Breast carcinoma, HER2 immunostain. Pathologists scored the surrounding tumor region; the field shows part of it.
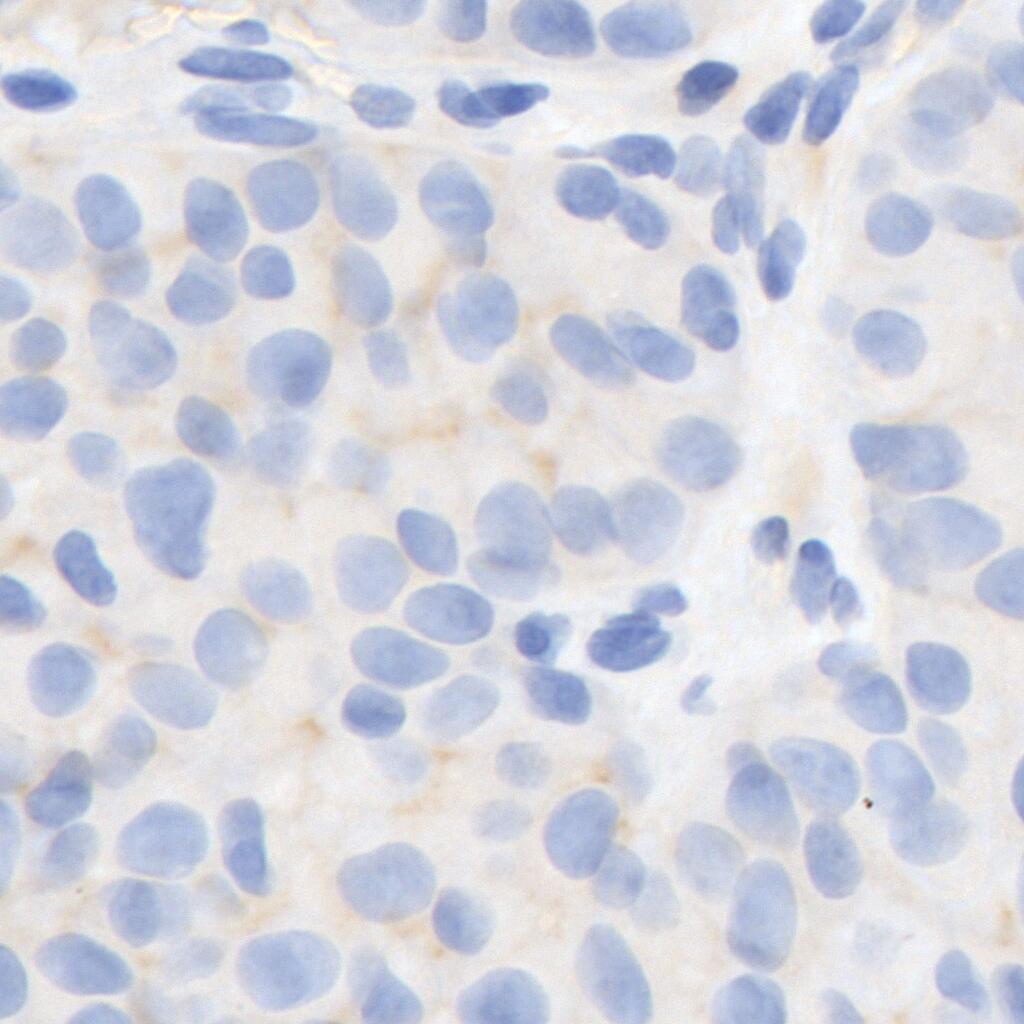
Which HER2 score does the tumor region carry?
HER2 score of the region: 0 (negative).